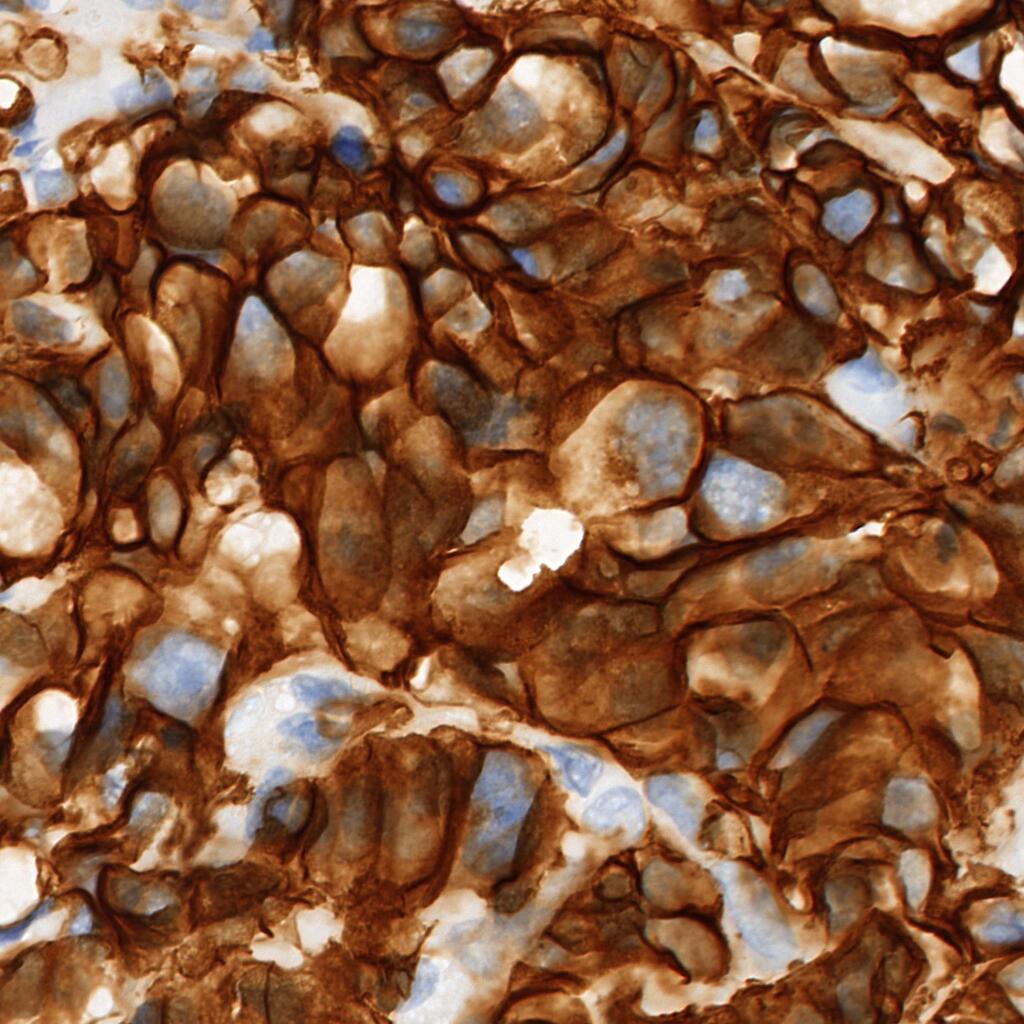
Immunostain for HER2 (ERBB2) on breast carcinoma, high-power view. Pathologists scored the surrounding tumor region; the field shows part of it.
IHC score of the tumor region: 3+
Interpretation: positive